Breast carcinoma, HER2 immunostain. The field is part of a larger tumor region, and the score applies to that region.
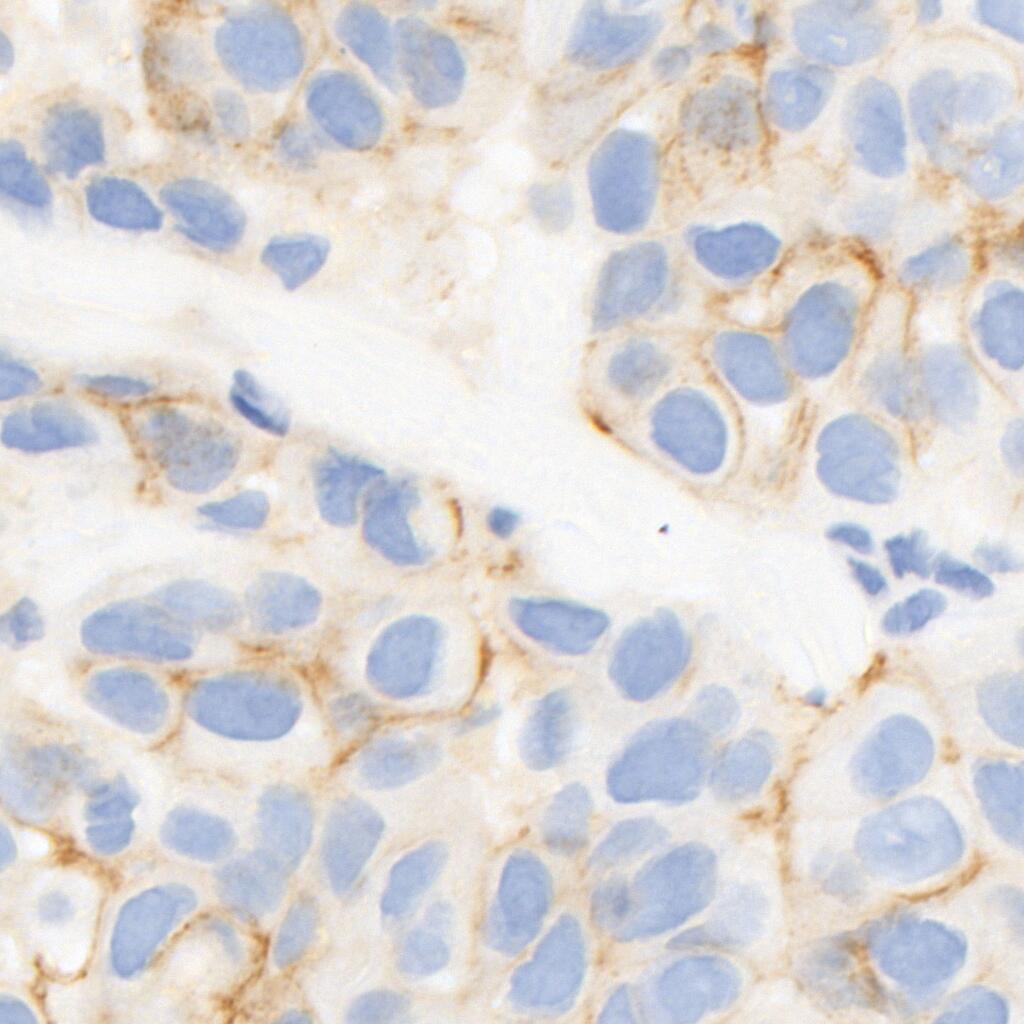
HER2 score of the region: 1+
Interpretation: negative